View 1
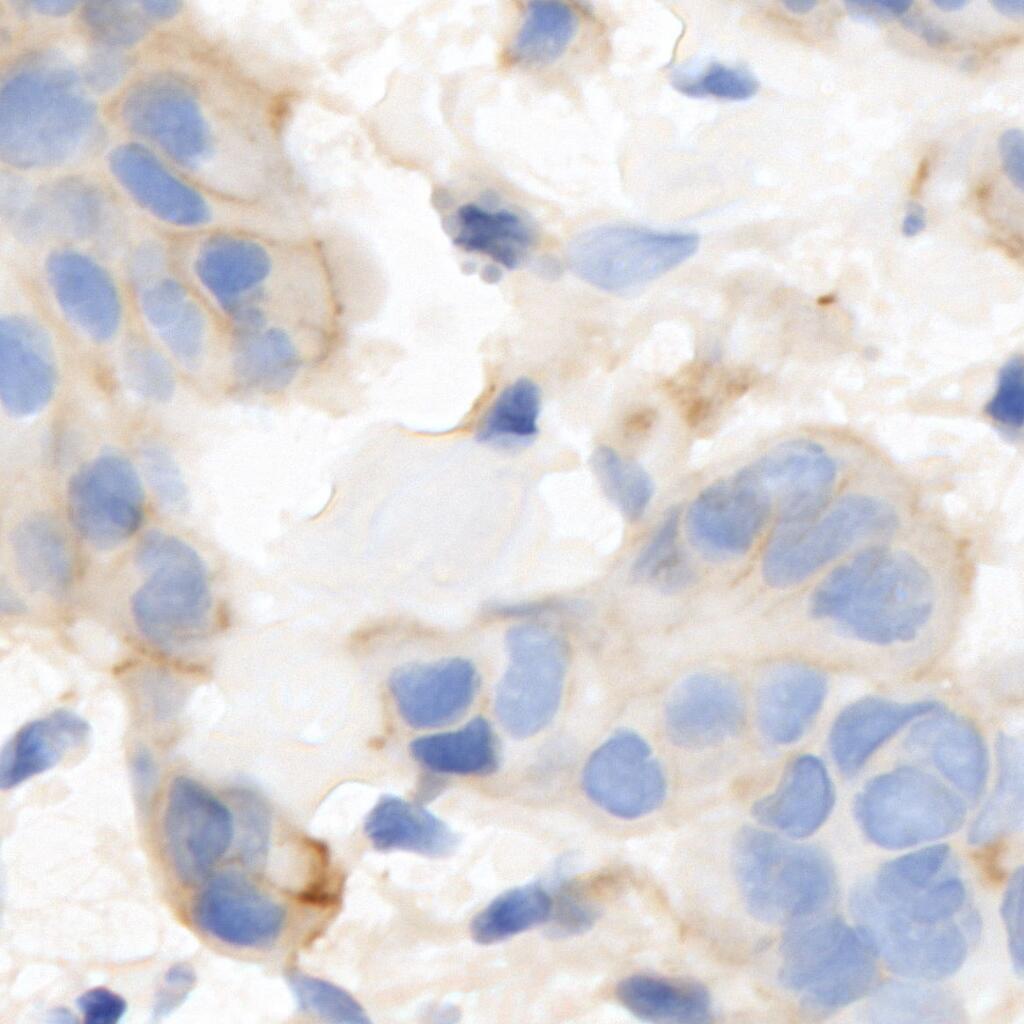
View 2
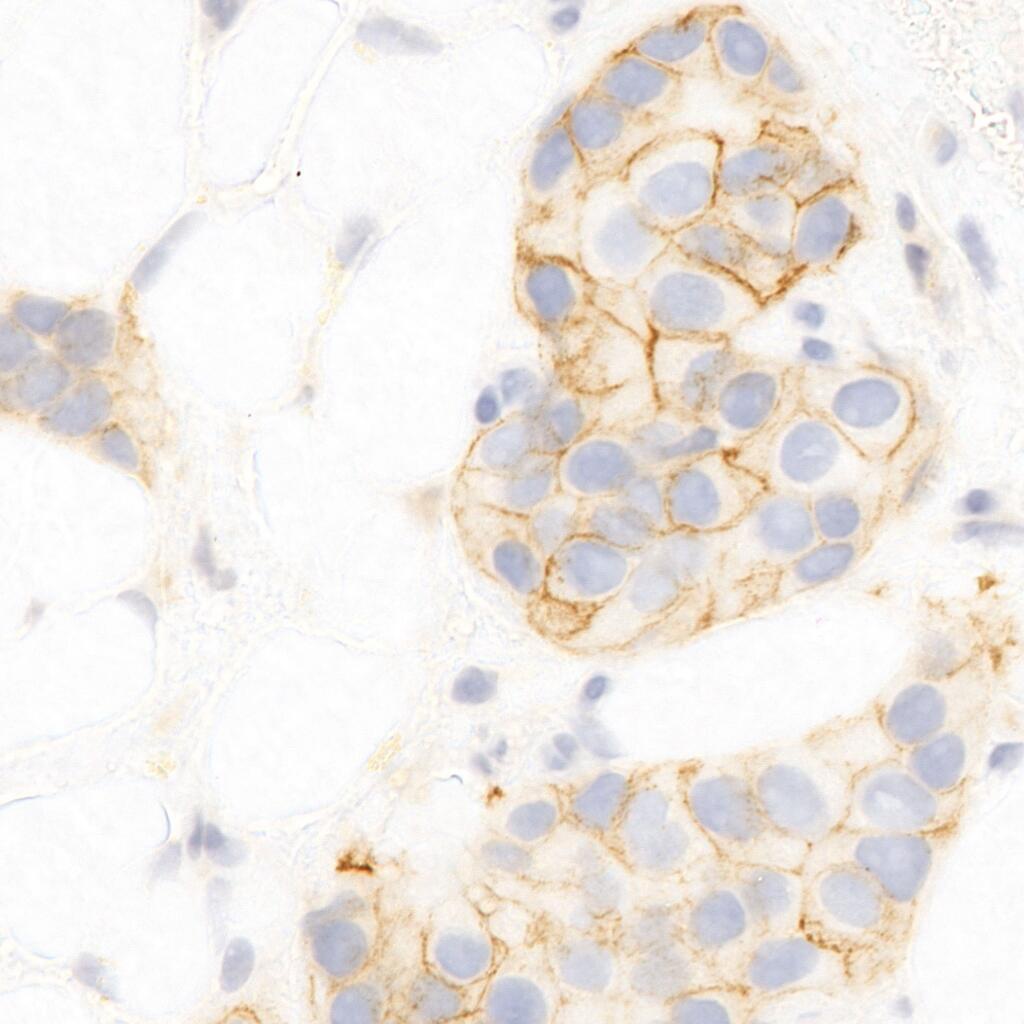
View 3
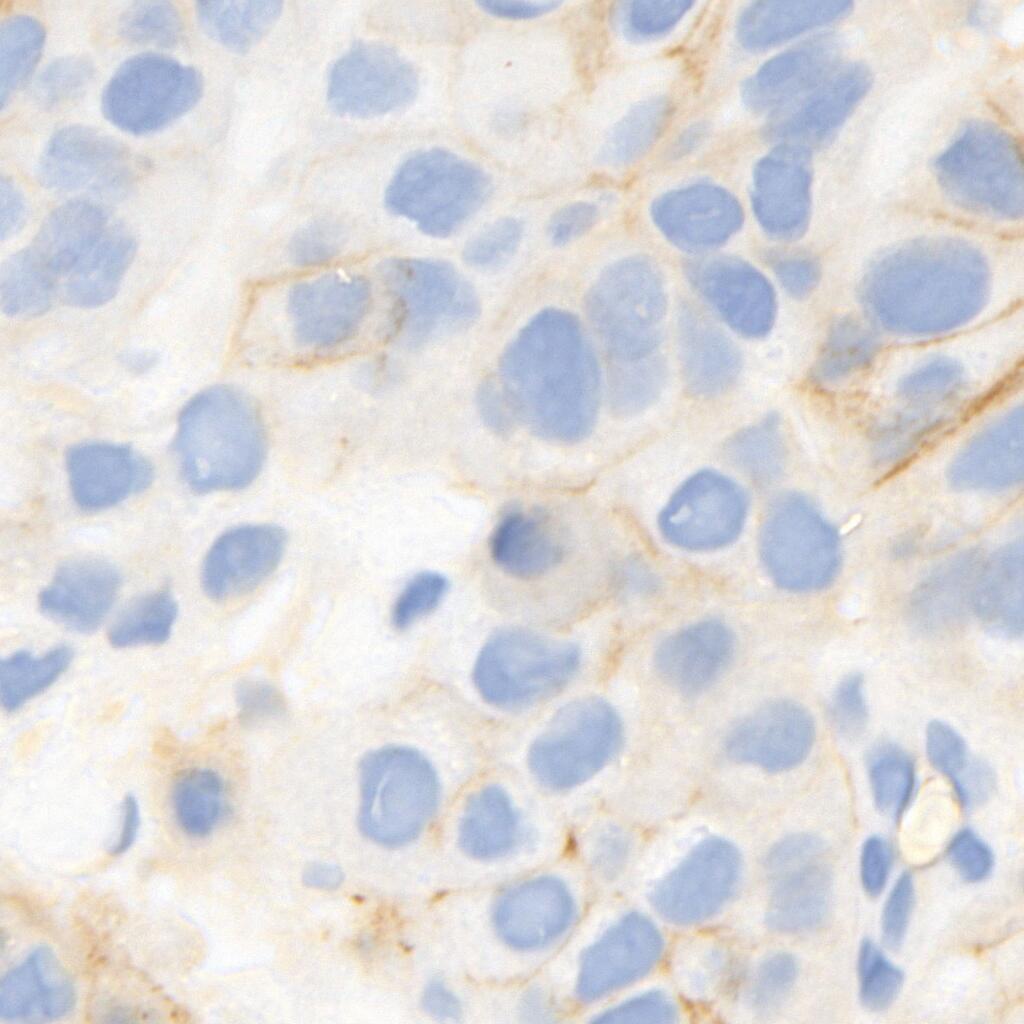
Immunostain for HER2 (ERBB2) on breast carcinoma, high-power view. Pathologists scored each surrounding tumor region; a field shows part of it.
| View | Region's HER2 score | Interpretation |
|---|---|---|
| 1 | 1+ | negative |
| 2 | 1+ | negative |
| 3 | 1+ | negative |